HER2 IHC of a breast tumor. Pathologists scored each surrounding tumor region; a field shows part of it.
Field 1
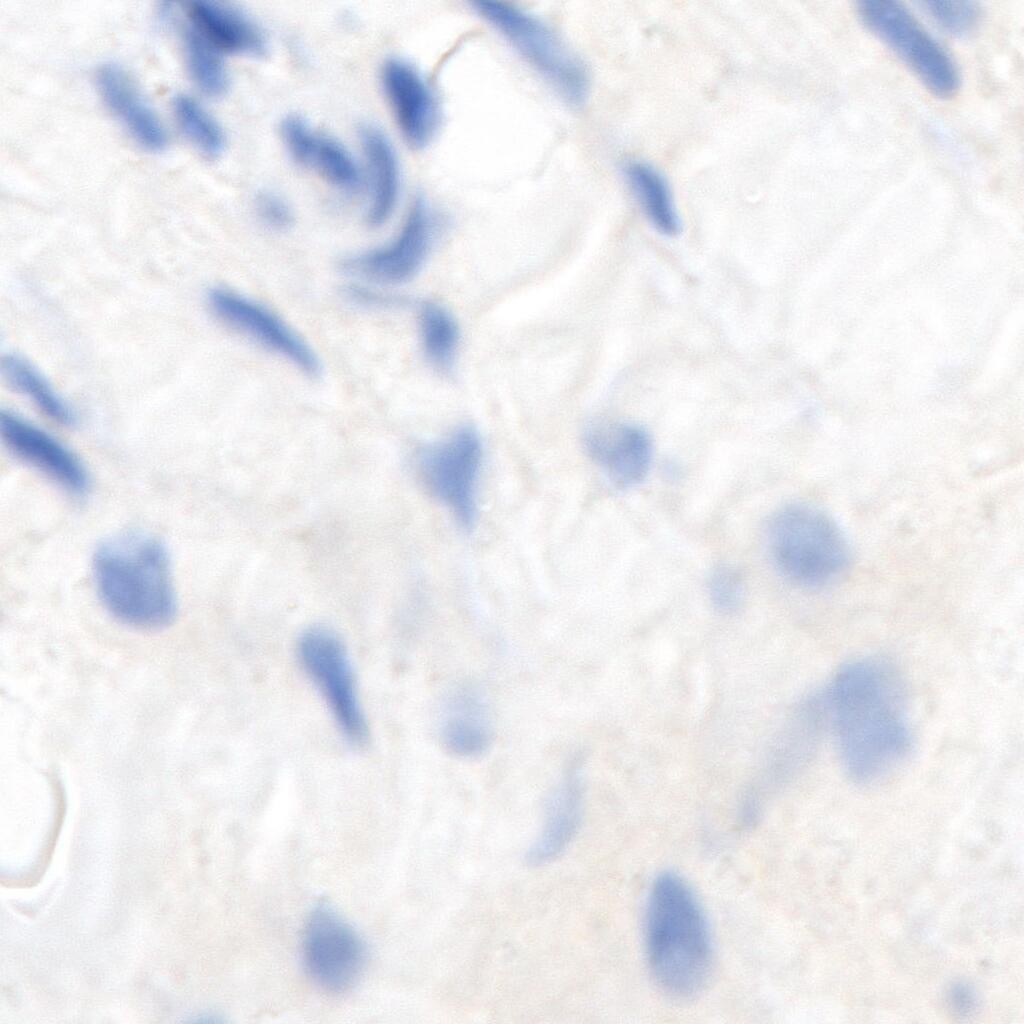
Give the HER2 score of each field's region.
The region scores 0, which is negative.
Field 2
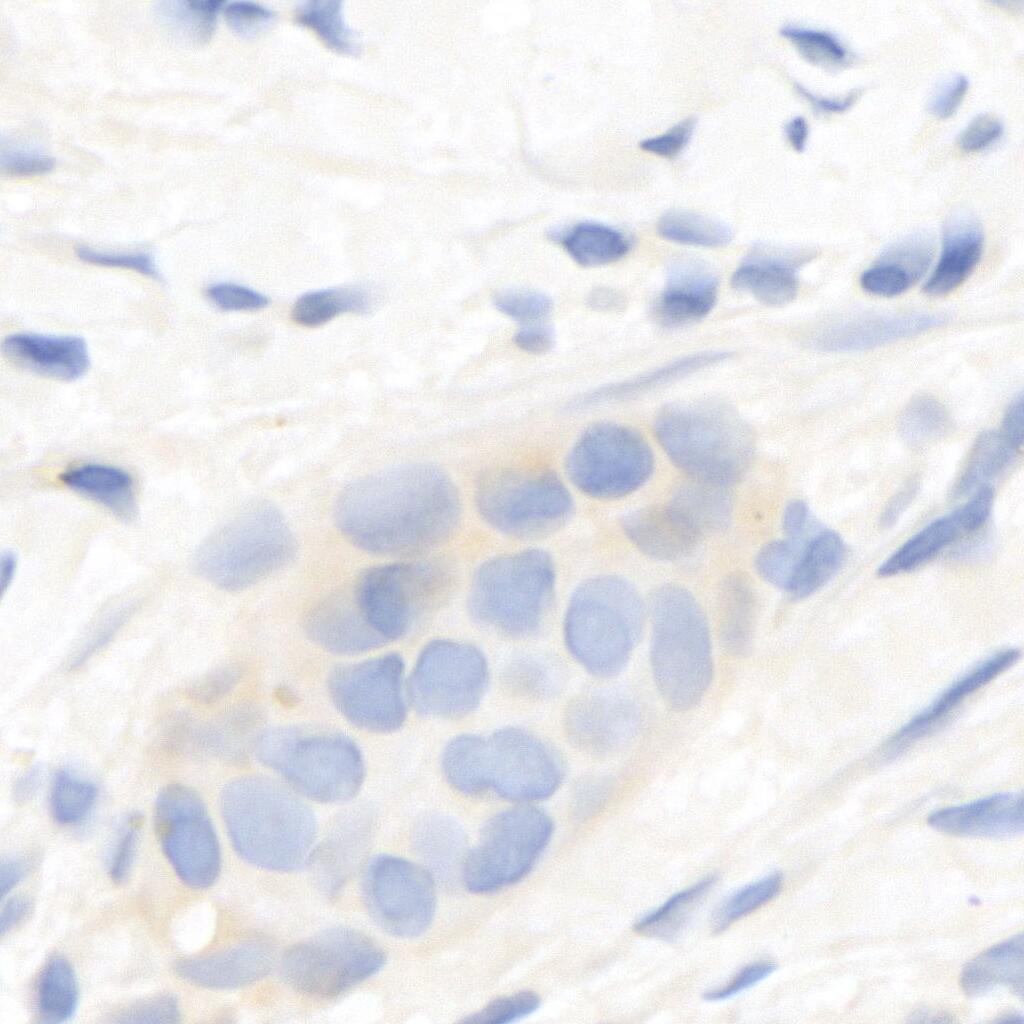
The region scores 0, which is negative.
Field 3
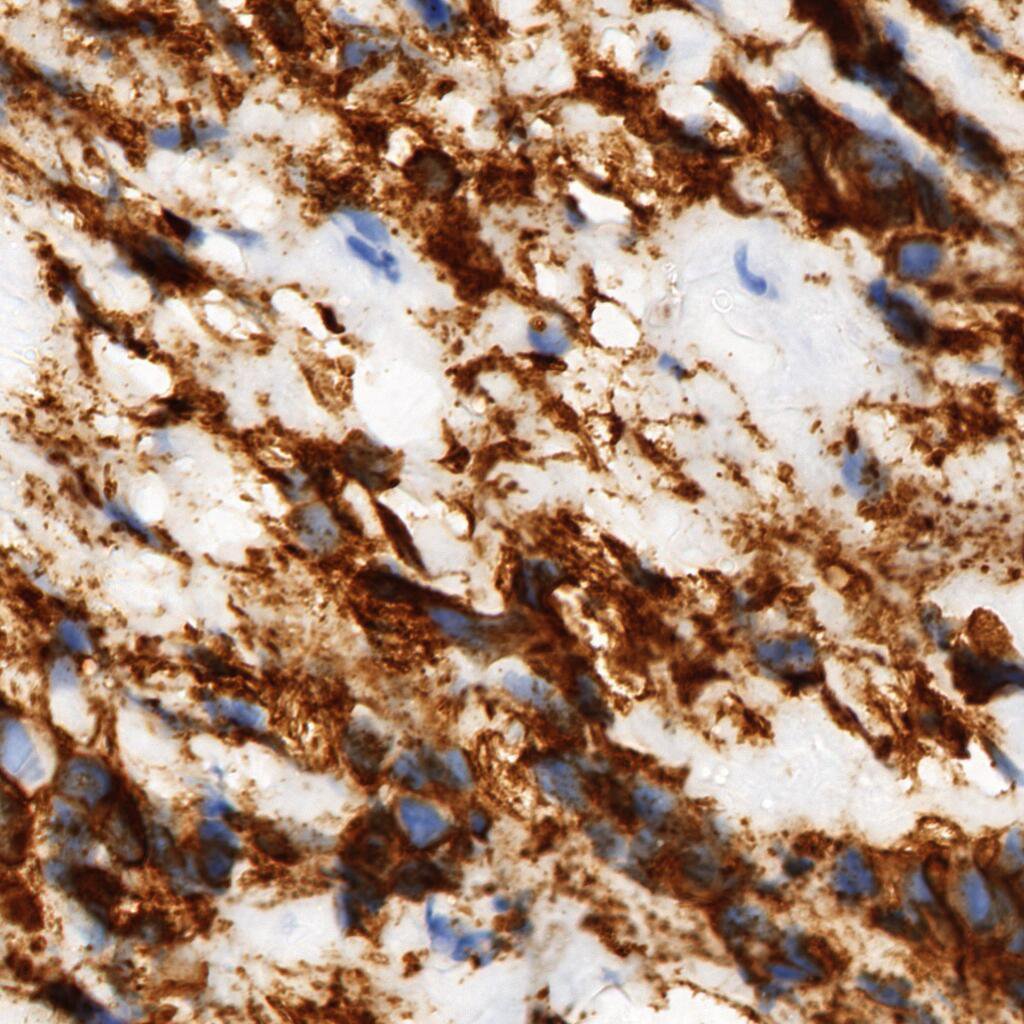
The region scores 3+, which is positive.